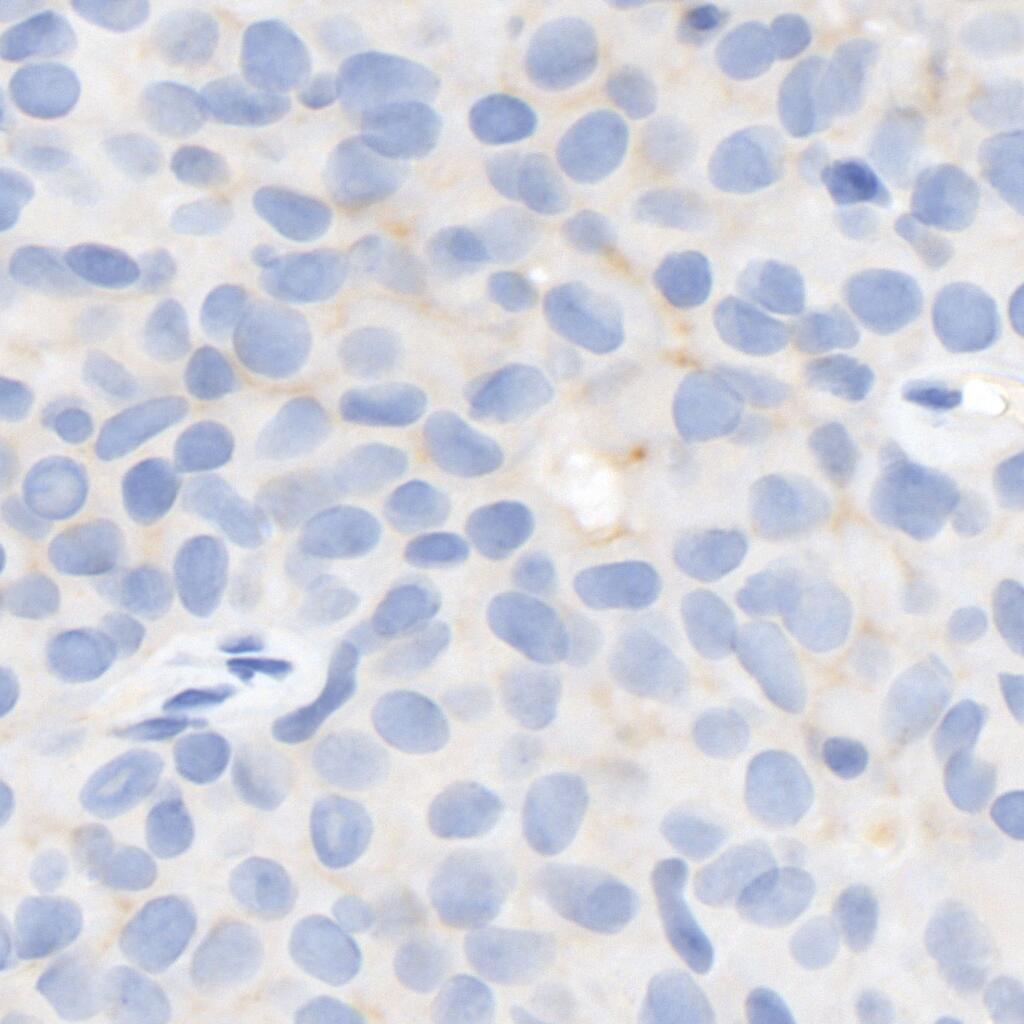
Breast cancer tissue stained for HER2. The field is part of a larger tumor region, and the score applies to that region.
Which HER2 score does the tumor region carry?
The region is negative for HER2 by immunohistochemistry (score 0).